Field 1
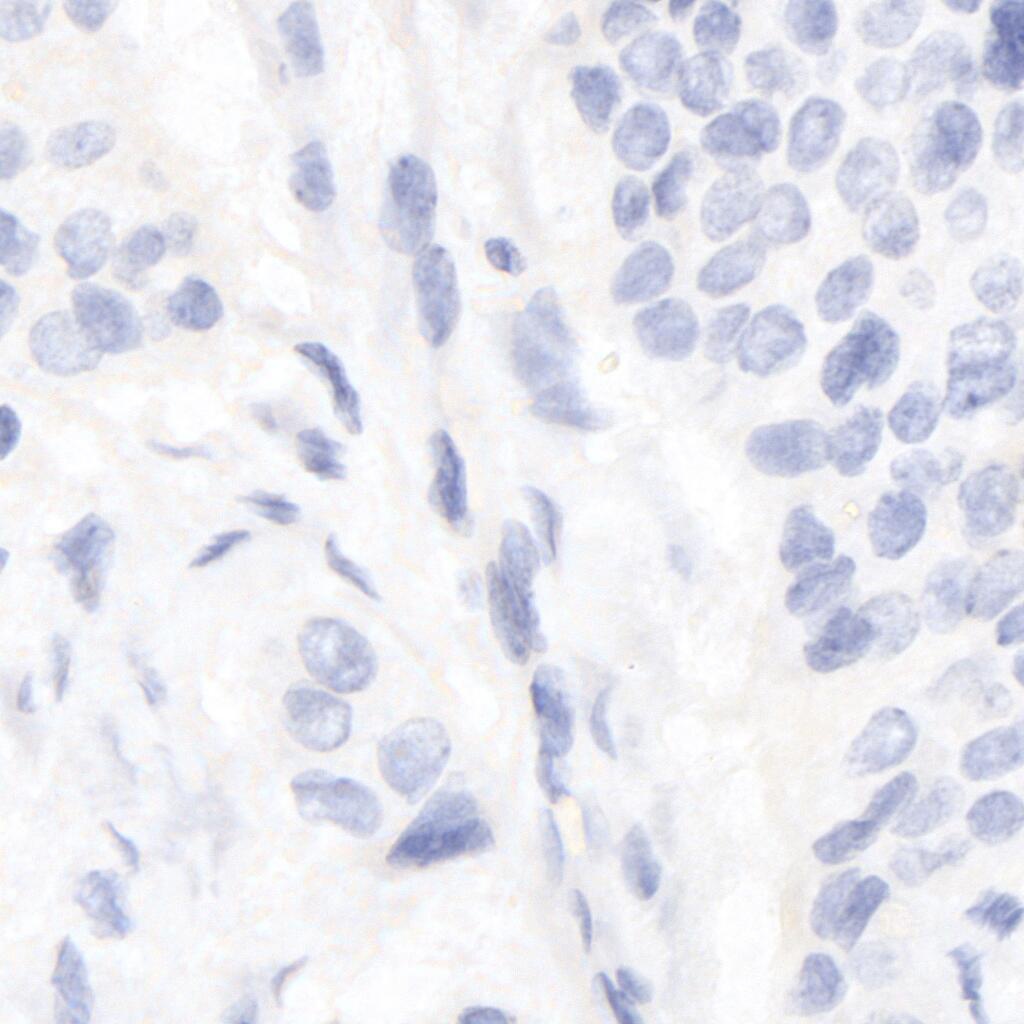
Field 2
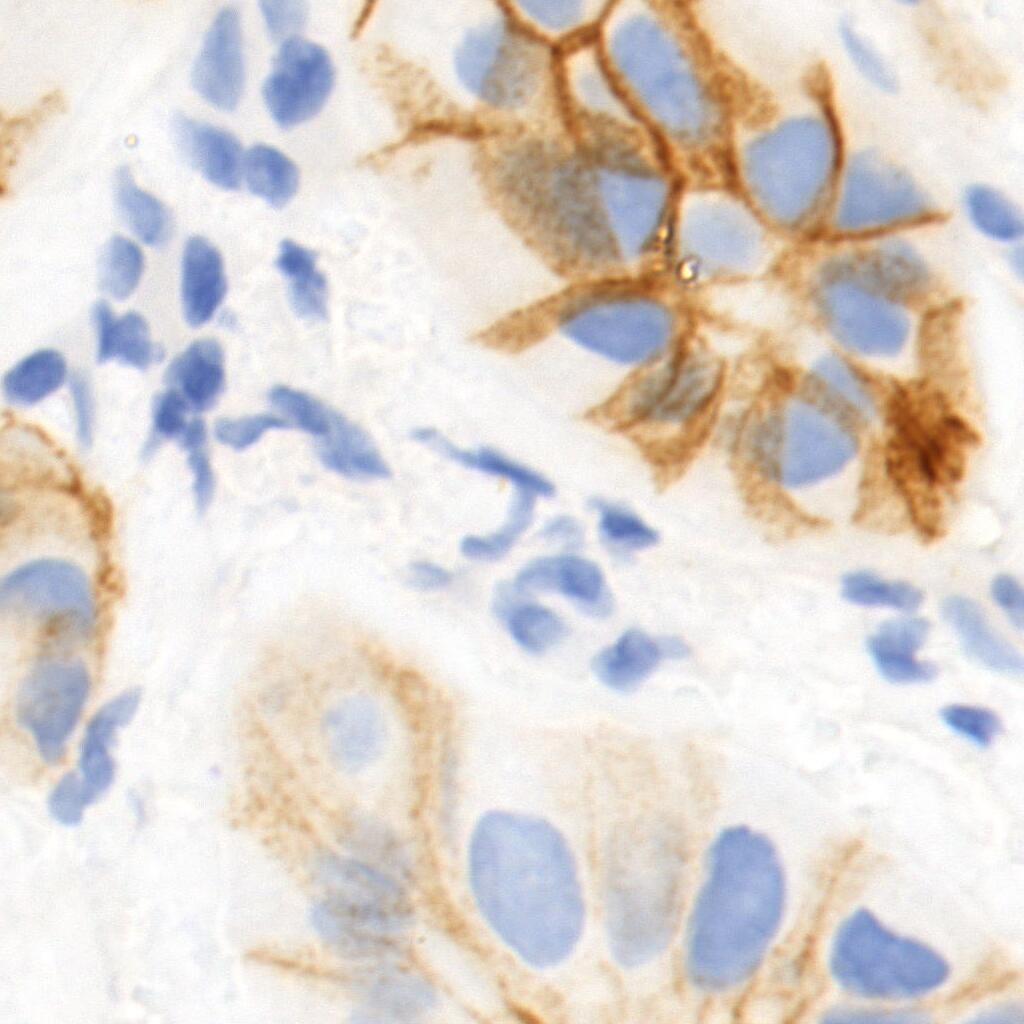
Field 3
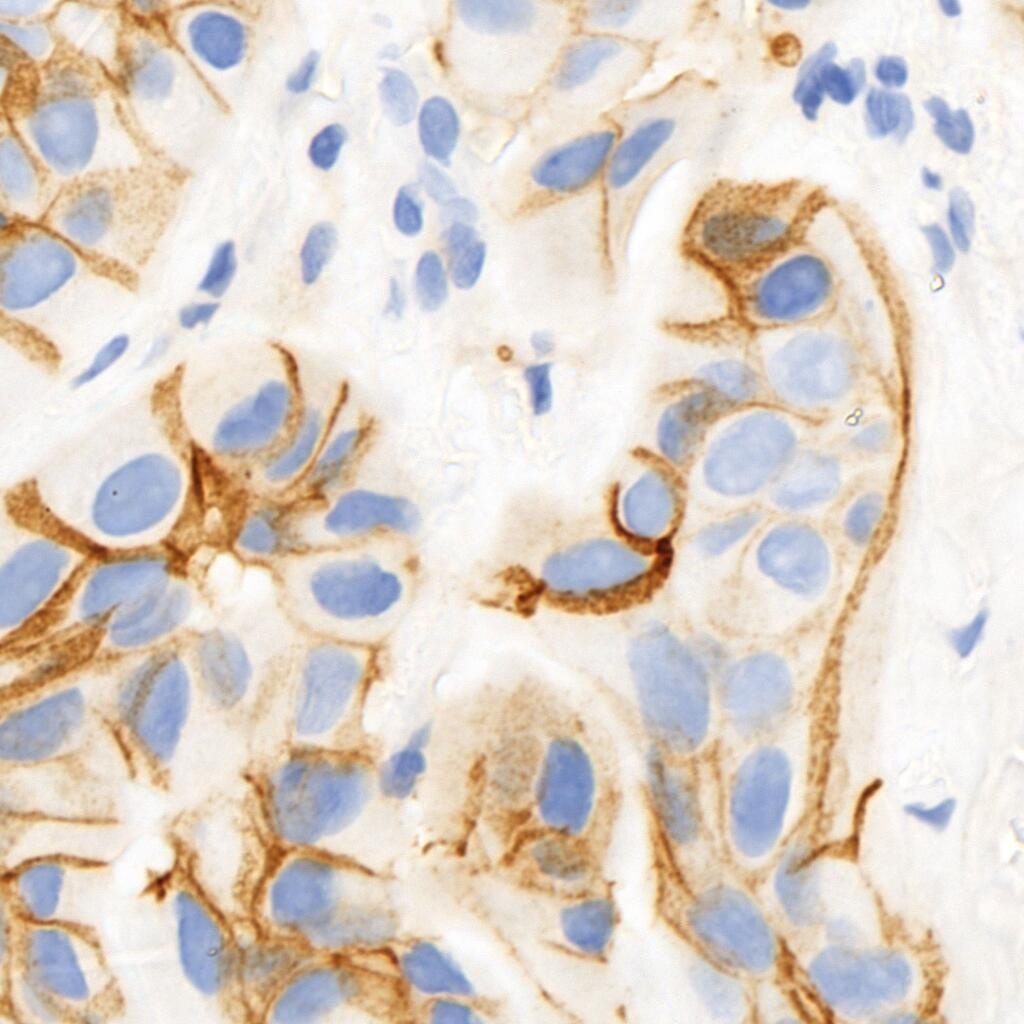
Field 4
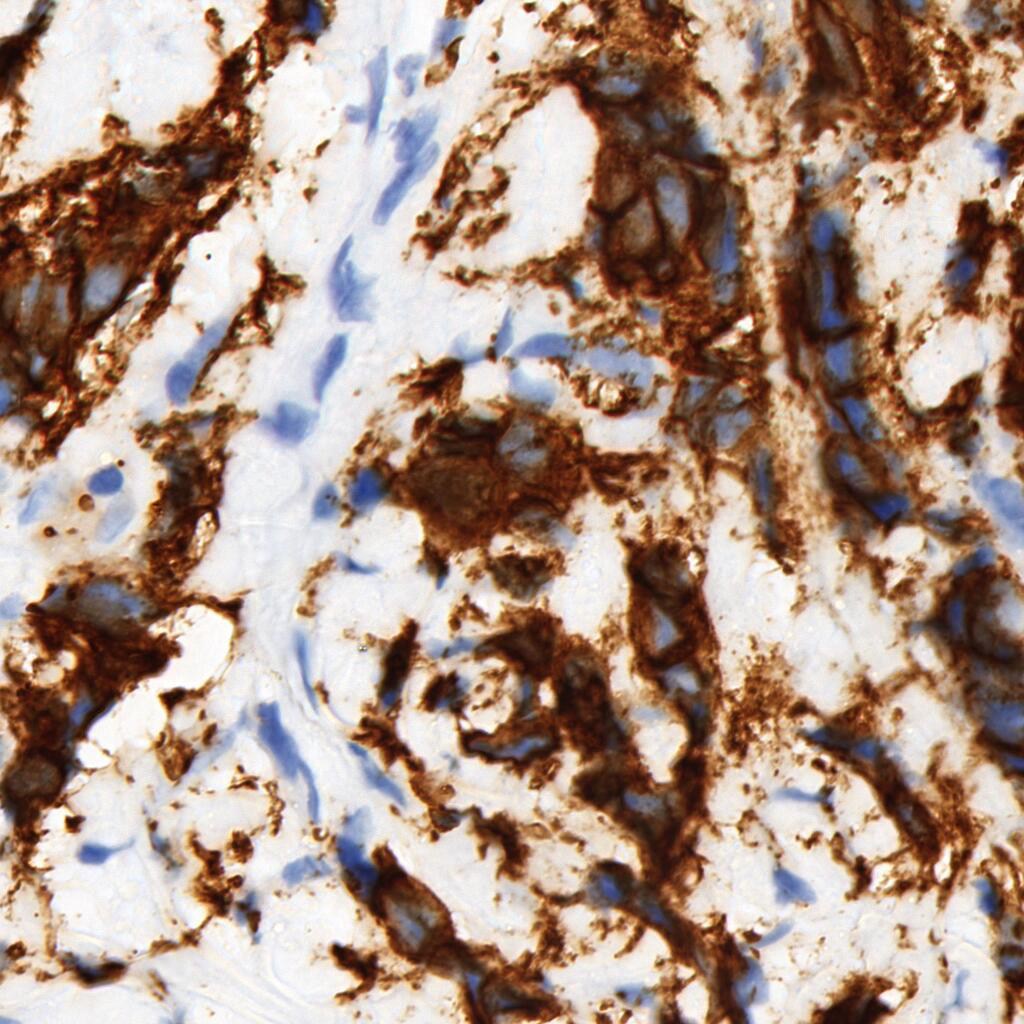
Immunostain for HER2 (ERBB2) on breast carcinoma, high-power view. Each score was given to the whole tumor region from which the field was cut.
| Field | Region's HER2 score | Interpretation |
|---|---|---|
| 1 | 0 | negative |
| 2 | 2+ | equivocal |
| 3 | 2+ | equivocal |
| 4 | 3+ | positive |